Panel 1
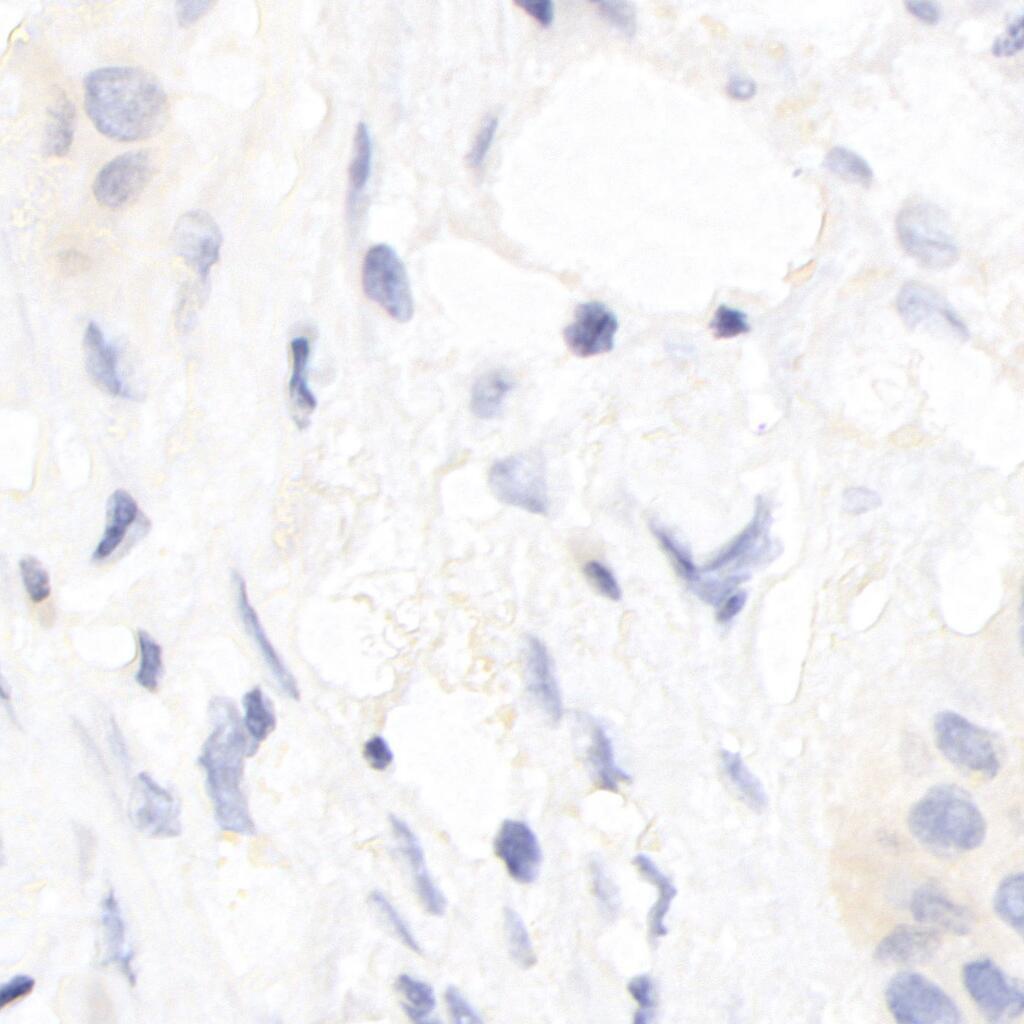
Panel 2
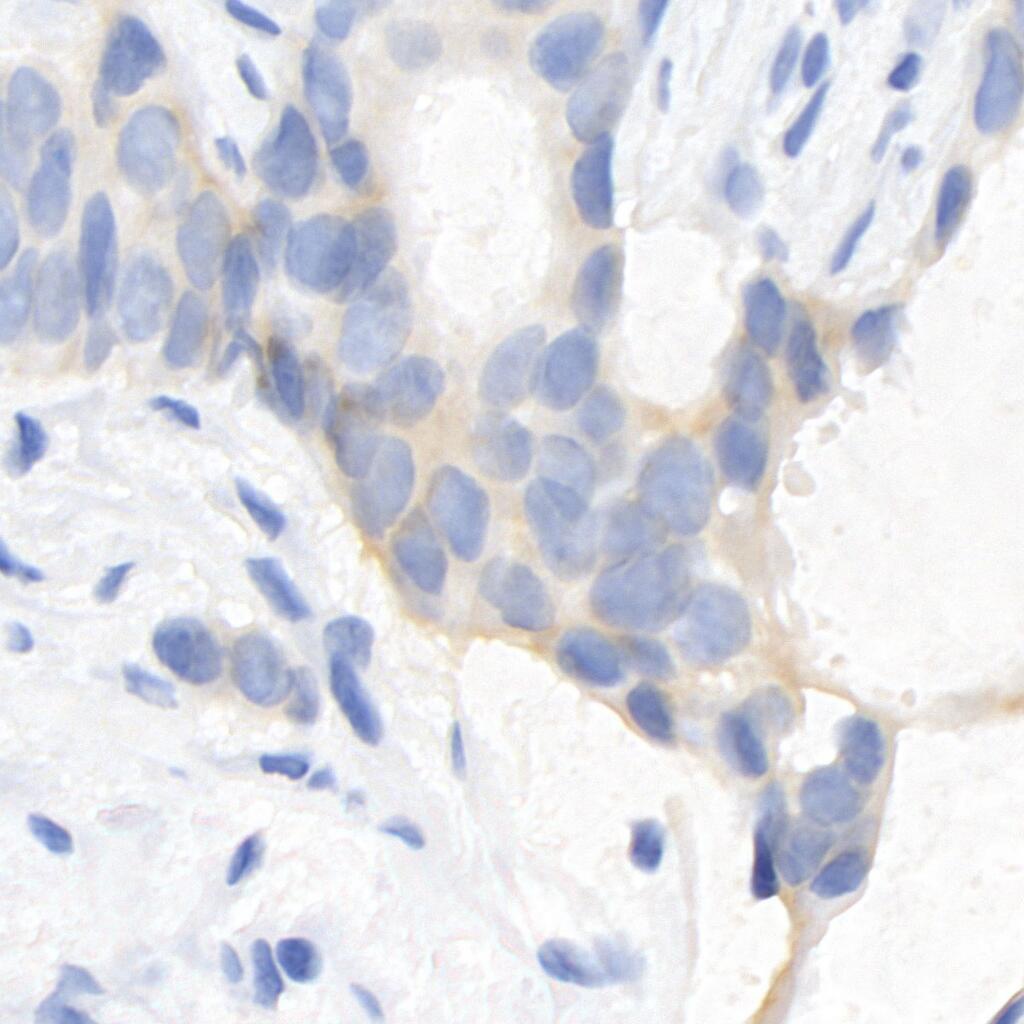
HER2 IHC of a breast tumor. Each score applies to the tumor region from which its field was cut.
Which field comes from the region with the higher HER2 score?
The region of Panel 2 (1+) scores higher than the region of Panel 1 (0).
Panel 1: negative.
Panel 2: negative.